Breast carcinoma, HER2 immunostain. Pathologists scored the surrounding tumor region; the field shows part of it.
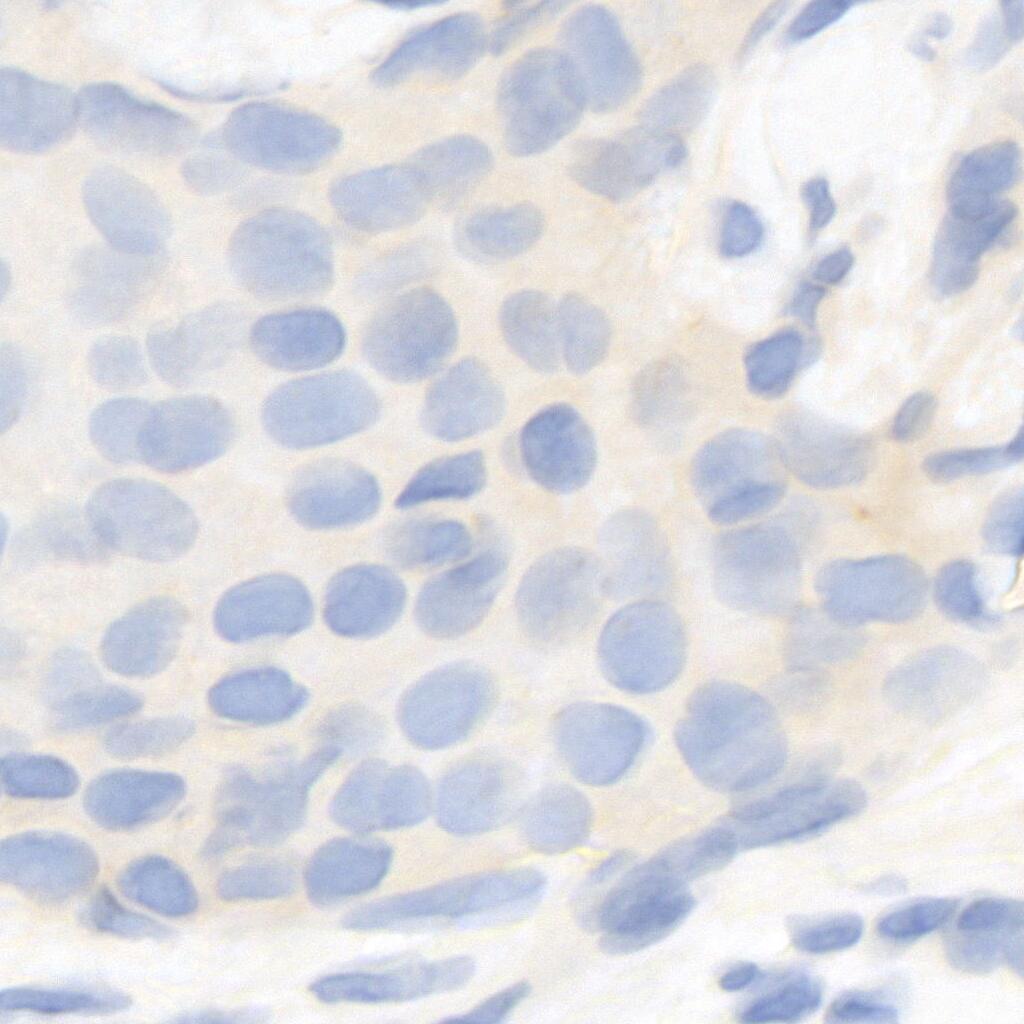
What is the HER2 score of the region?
Region's HER2 IHC score: 0 (negative).